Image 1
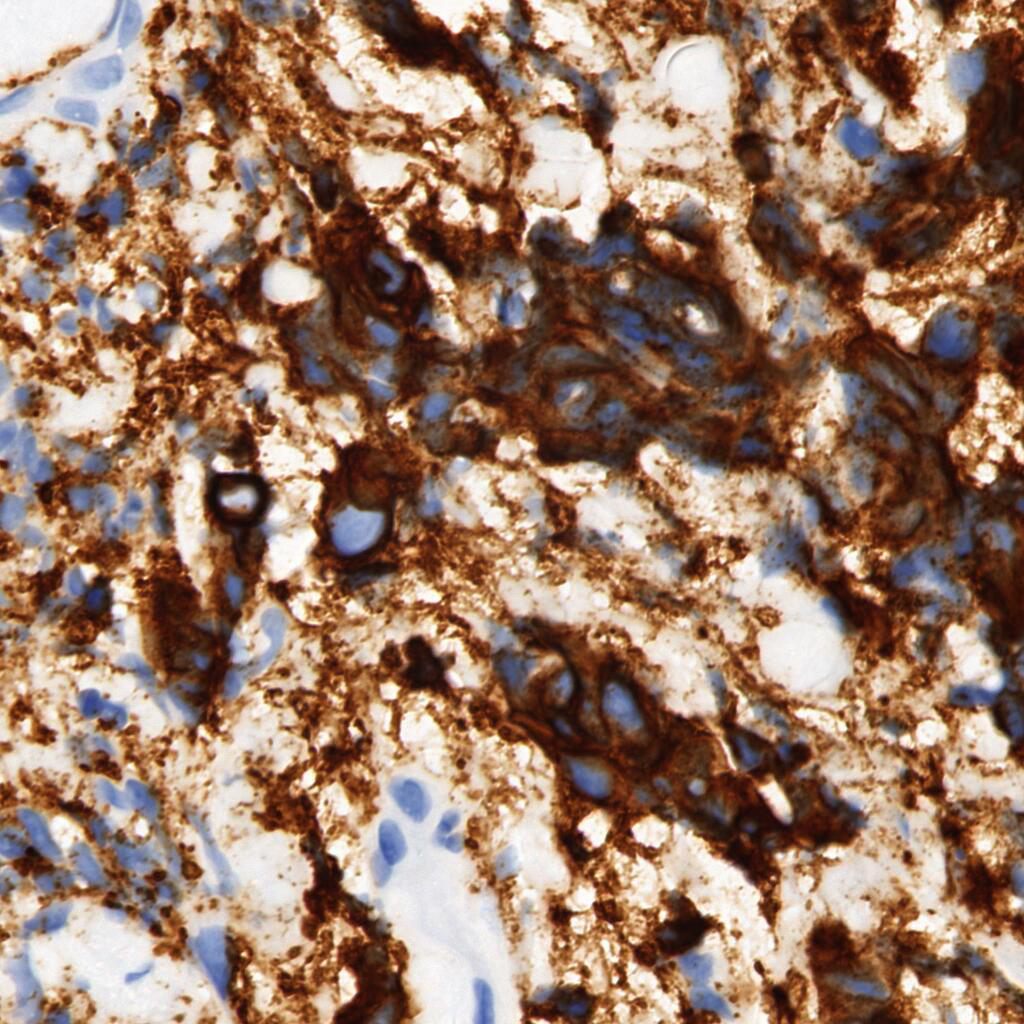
HER2 IHC of a breast tumor.
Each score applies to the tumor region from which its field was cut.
HER2 score of the region: 3+, positive.
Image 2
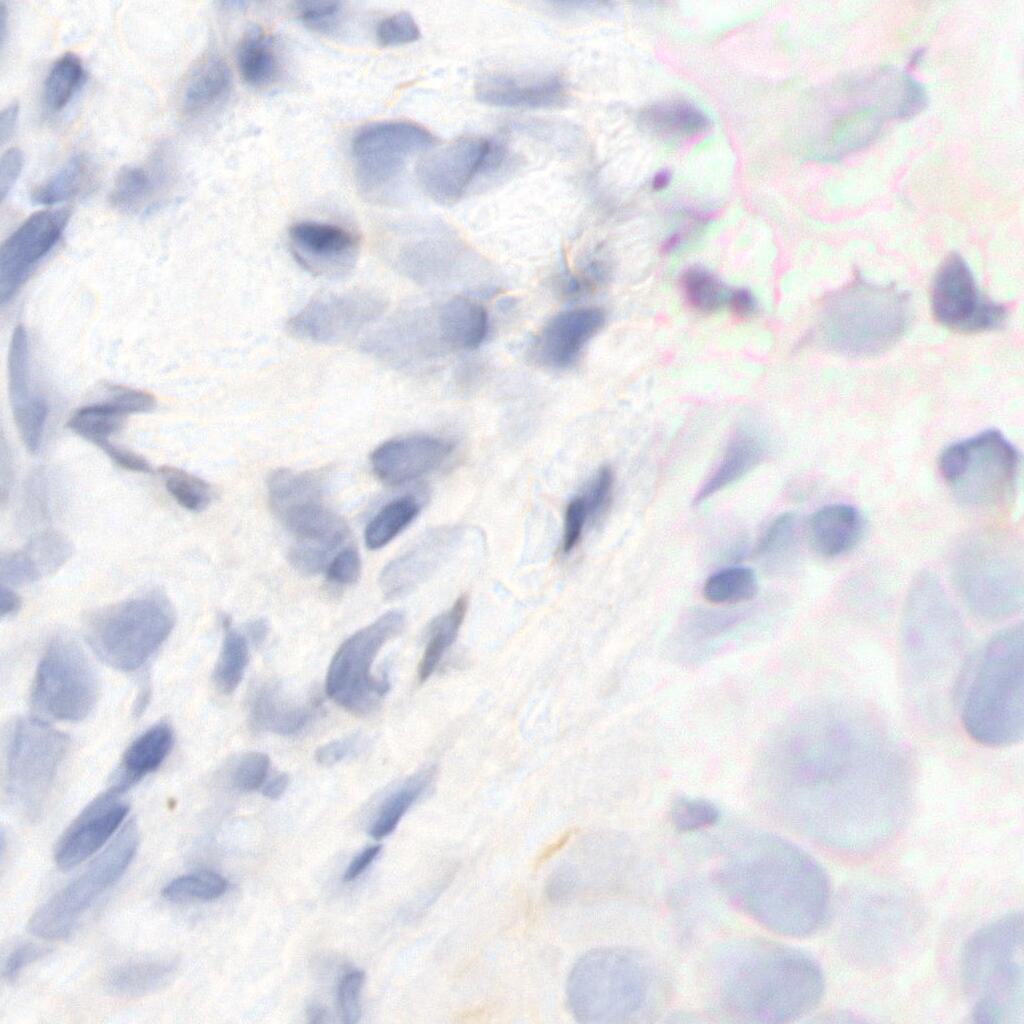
HER2 score of the region: 0, negative.
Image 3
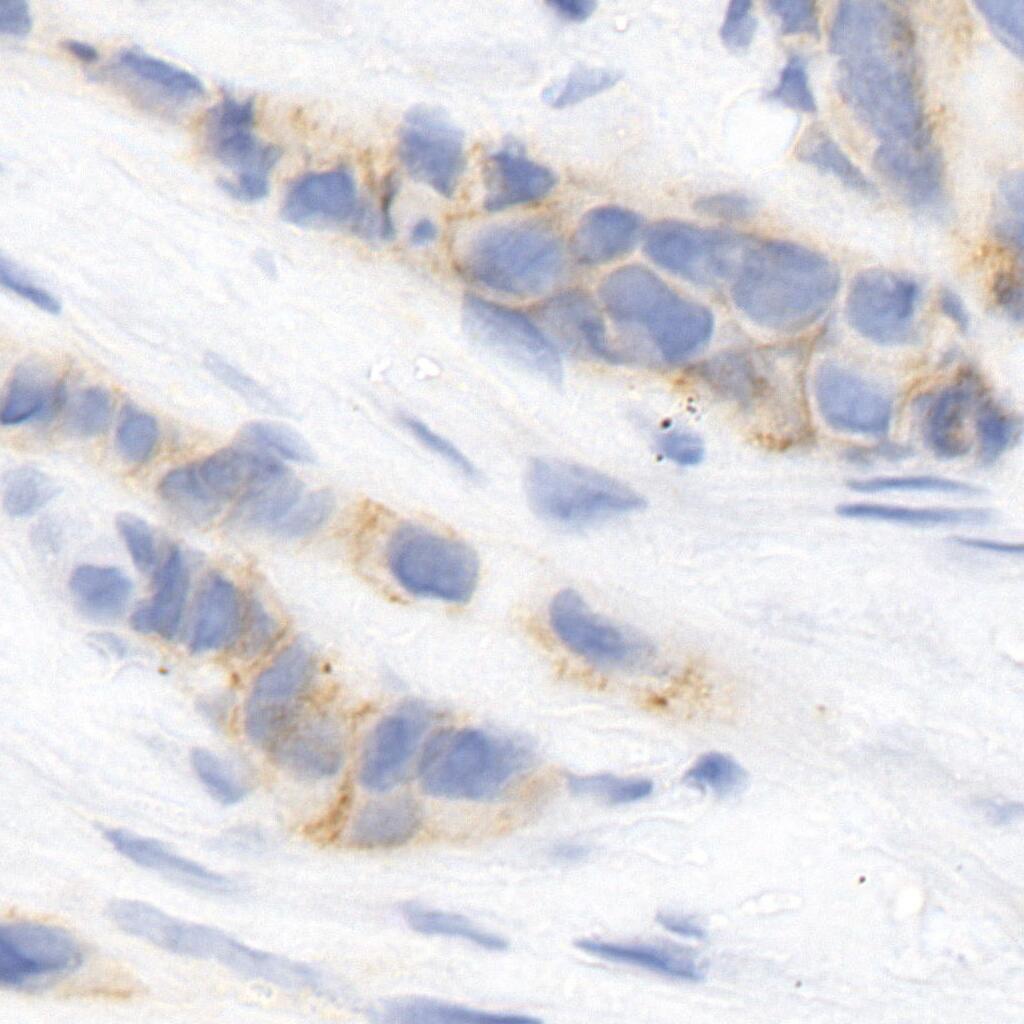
The region is negative for HER2 by immunohistochemistry (score 1+).
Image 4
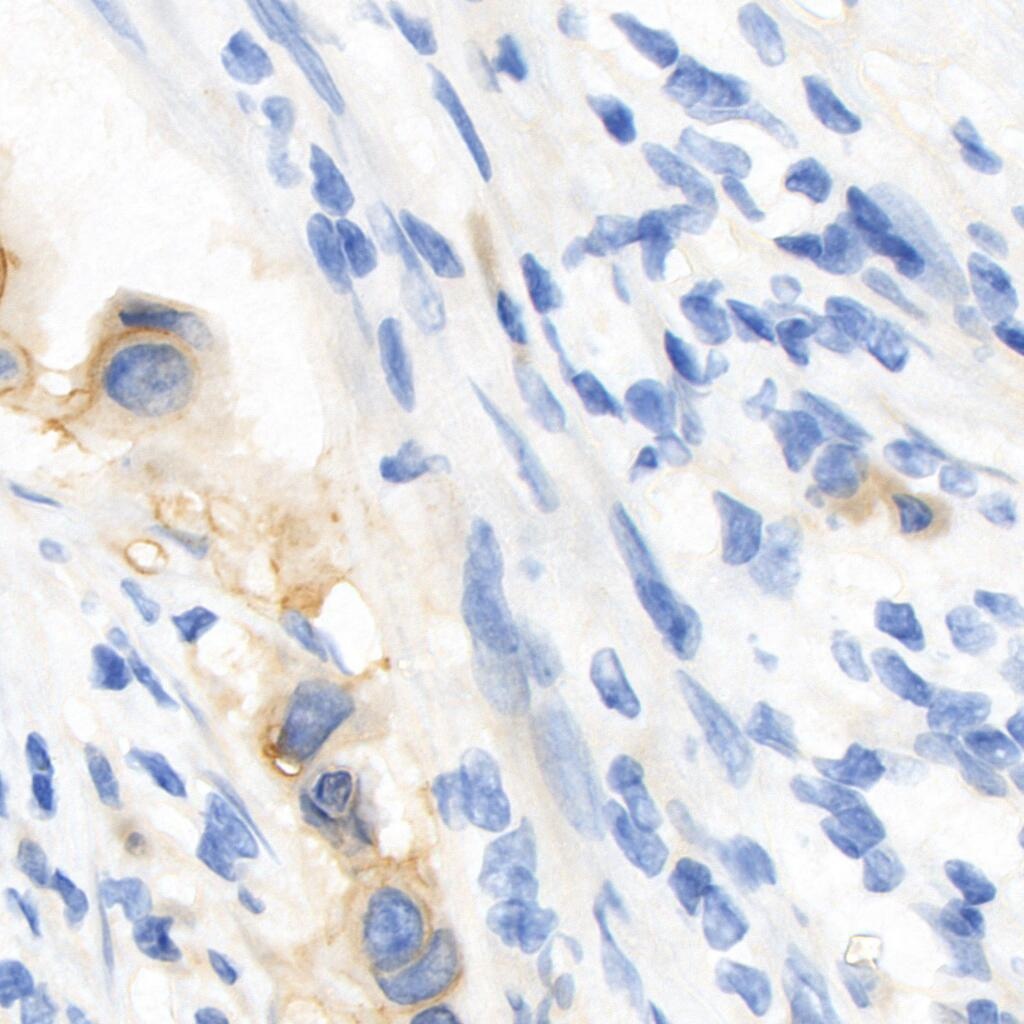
The region is negative for HER2 by immunohistochemistry (score 0).